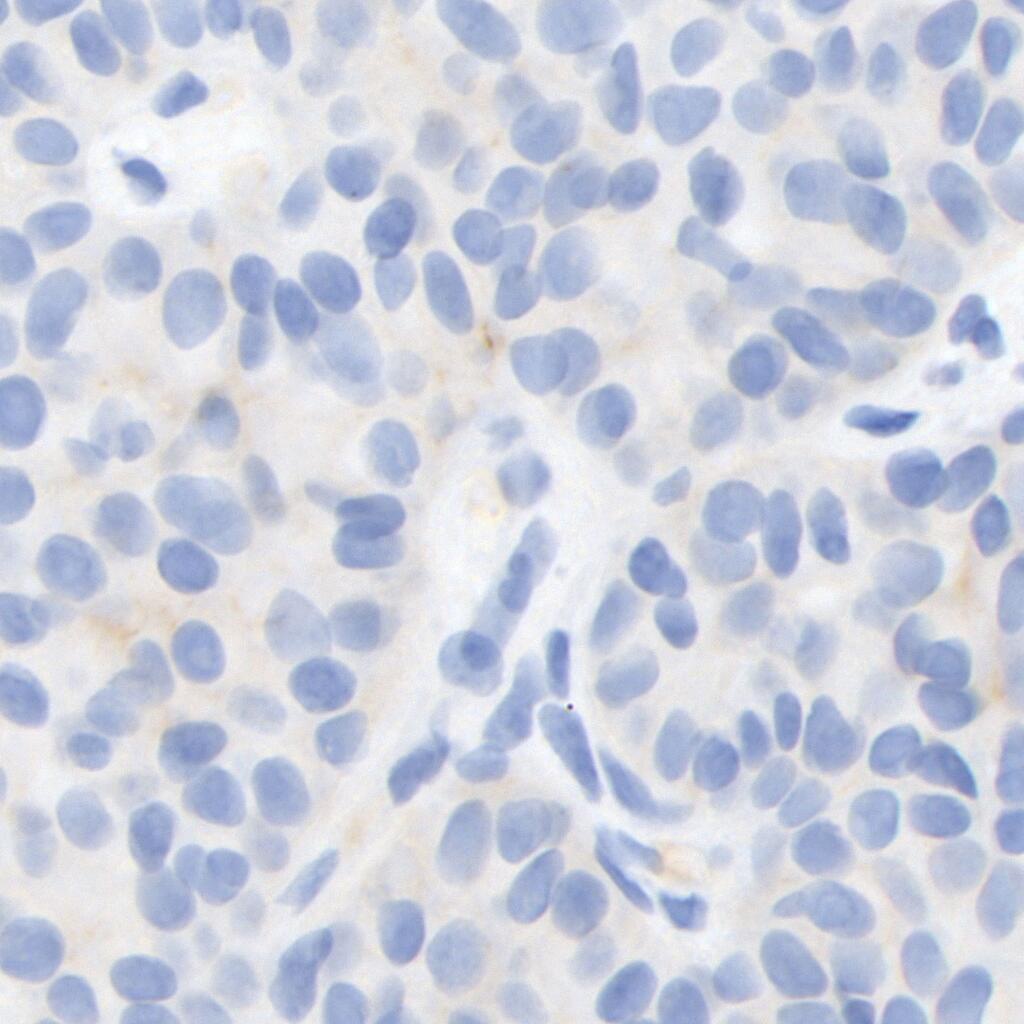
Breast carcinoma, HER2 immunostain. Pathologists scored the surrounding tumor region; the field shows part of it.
HER2 score of the region: 0
Interpretation: negative